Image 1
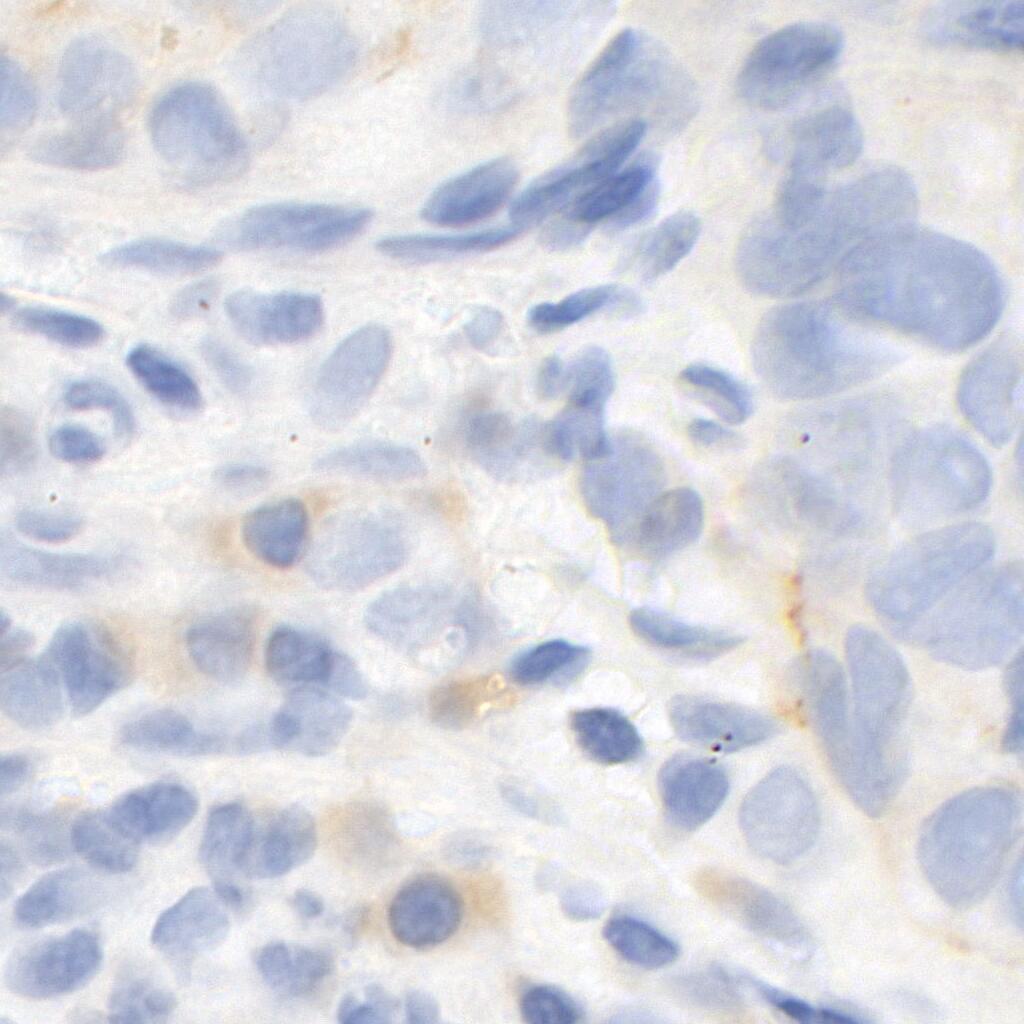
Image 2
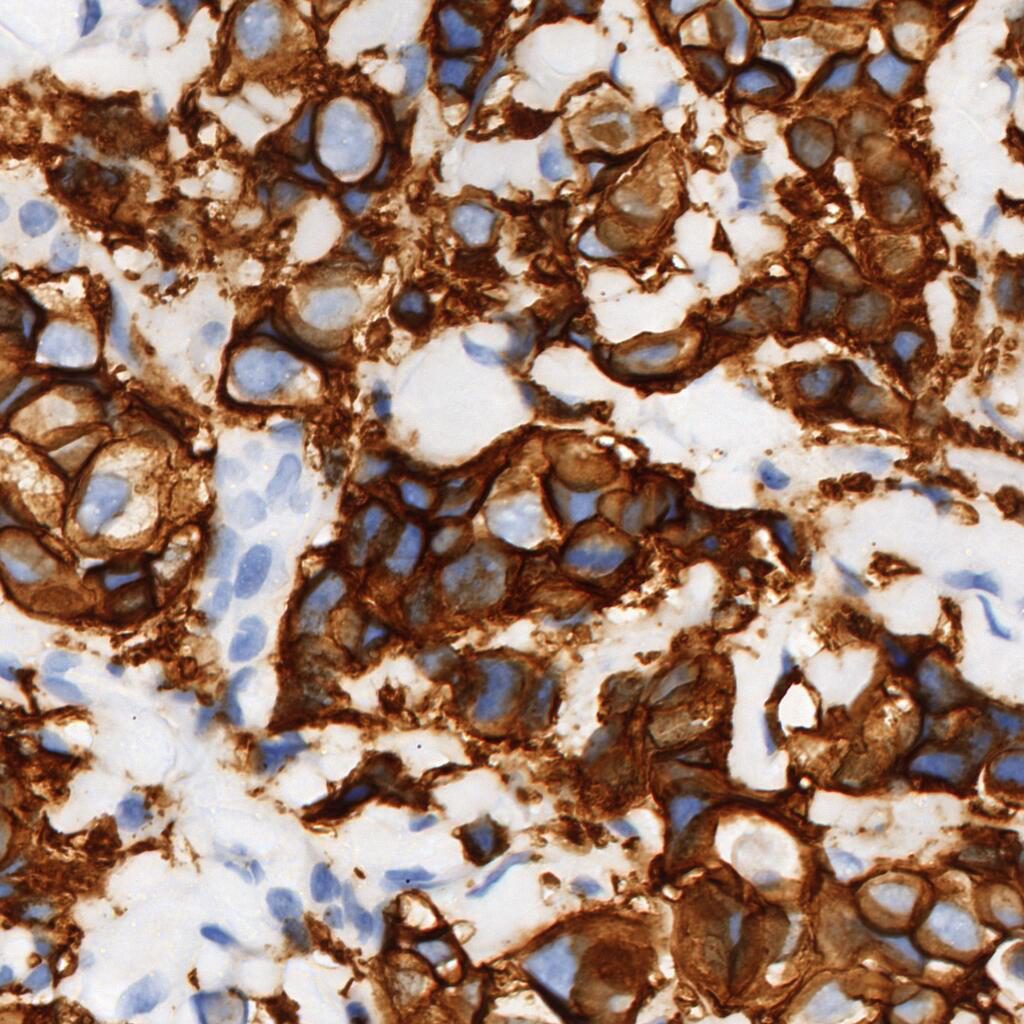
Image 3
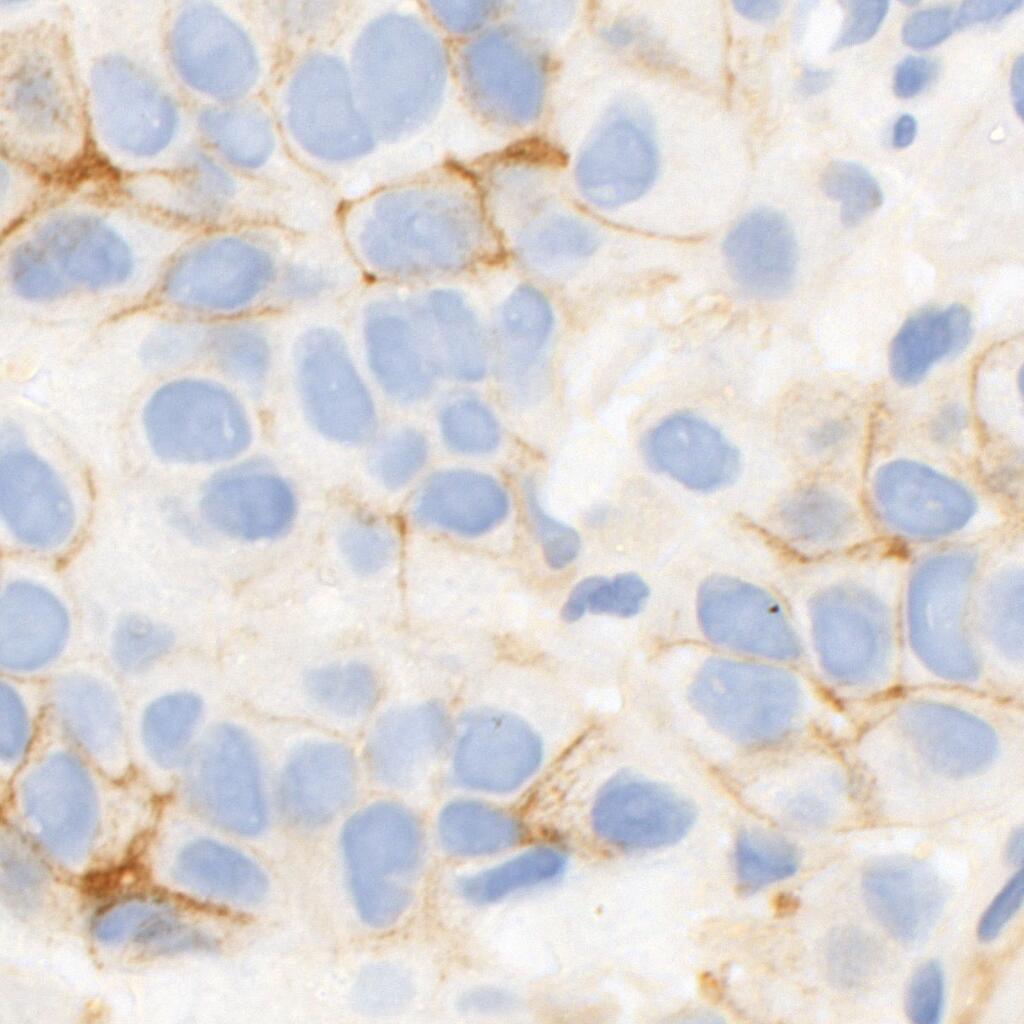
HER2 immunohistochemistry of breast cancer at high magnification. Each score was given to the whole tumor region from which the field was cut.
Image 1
Region's HER2 IHC score: 0
Interpretation: negative
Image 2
HER2 score of the region: 3+
Interpretation: positive
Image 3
IHC score of the tumor region: 1+
Interpretation: negative